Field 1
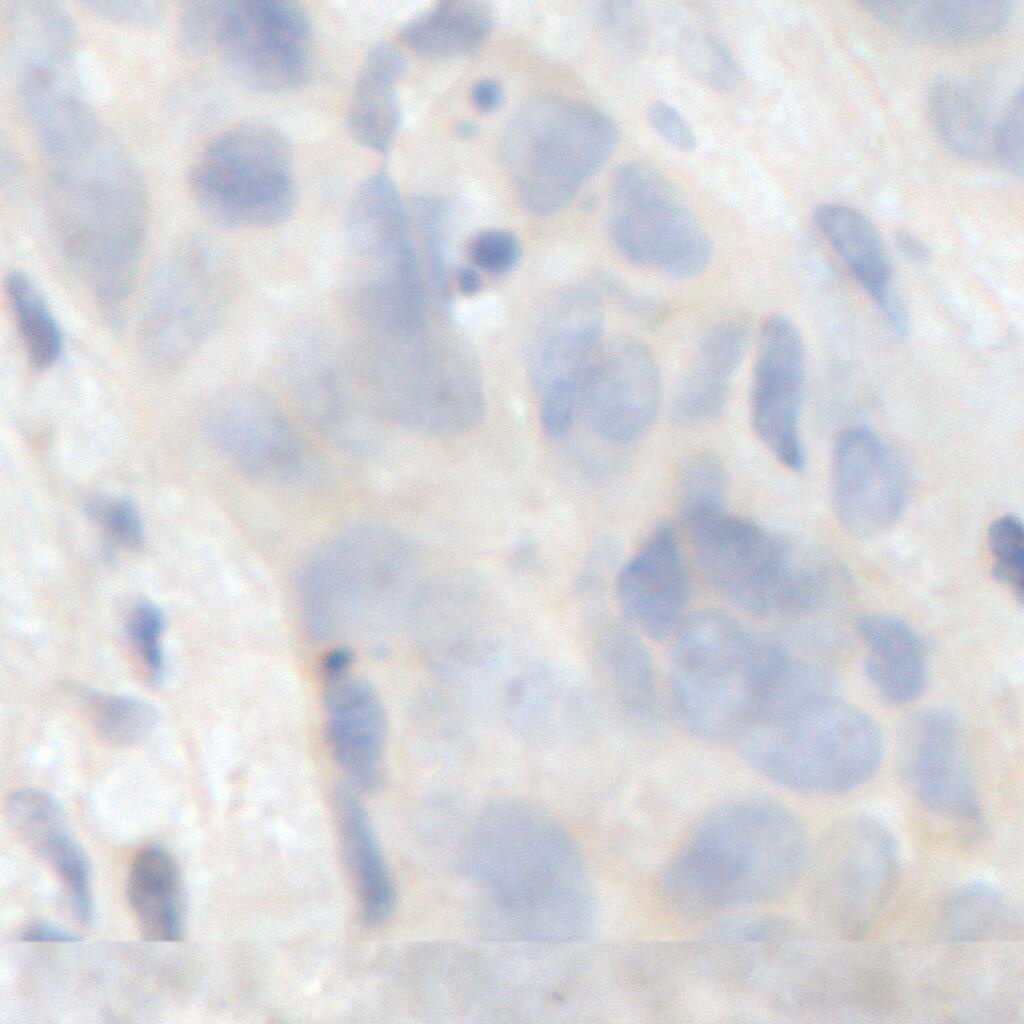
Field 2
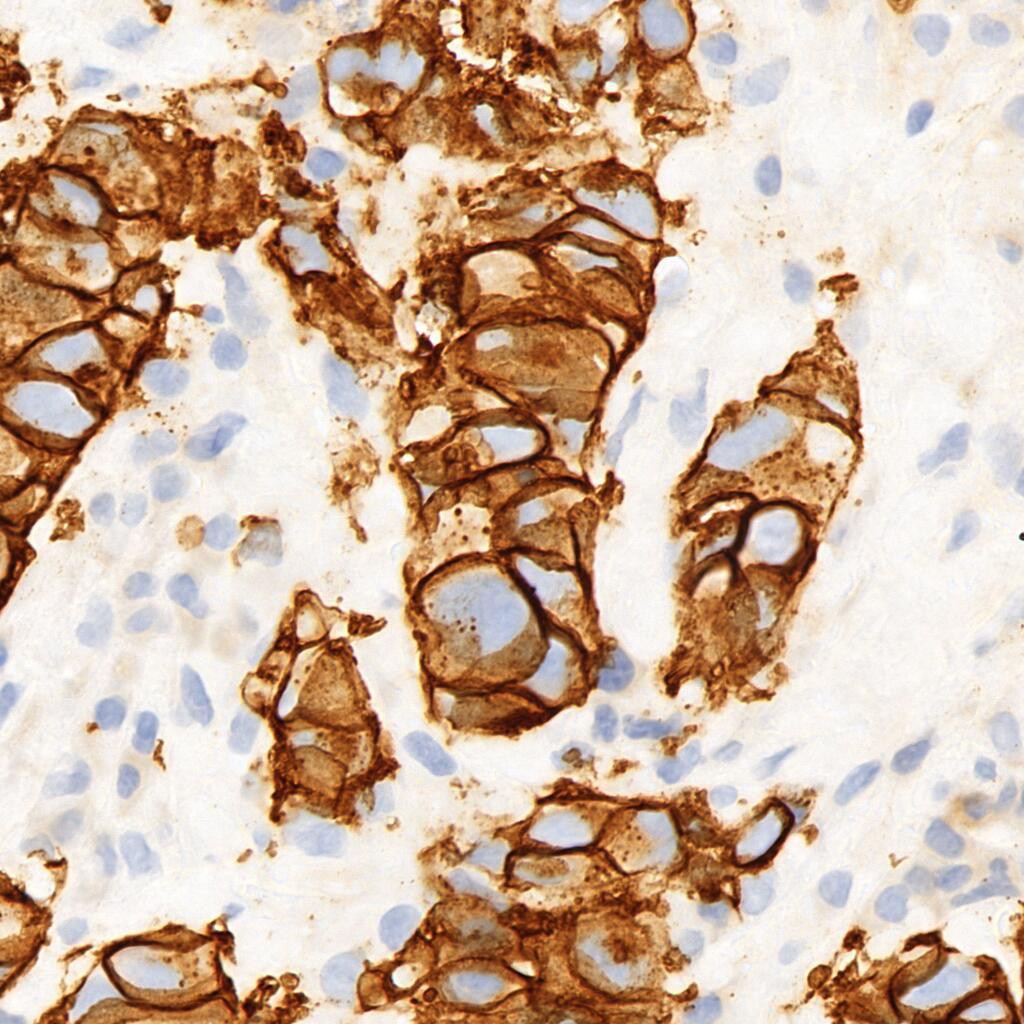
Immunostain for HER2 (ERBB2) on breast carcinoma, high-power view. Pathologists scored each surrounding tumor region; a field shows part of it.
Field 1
The region scores 1+, which is negative.
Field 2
HER2 score of the region: 3+, positive.